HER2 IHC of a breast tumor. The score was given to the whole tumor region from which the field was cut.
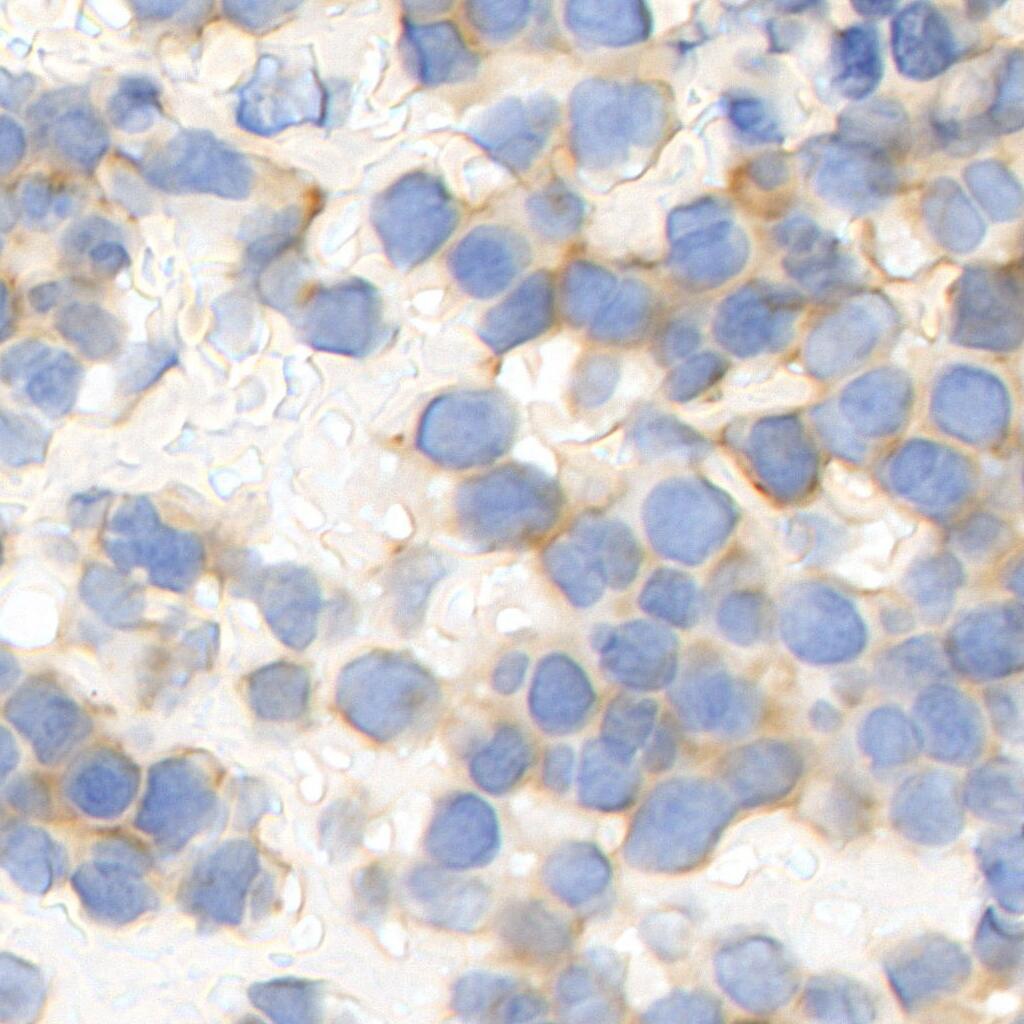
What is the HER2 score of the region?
Region's HER2 IHC score: 1+ (negative).